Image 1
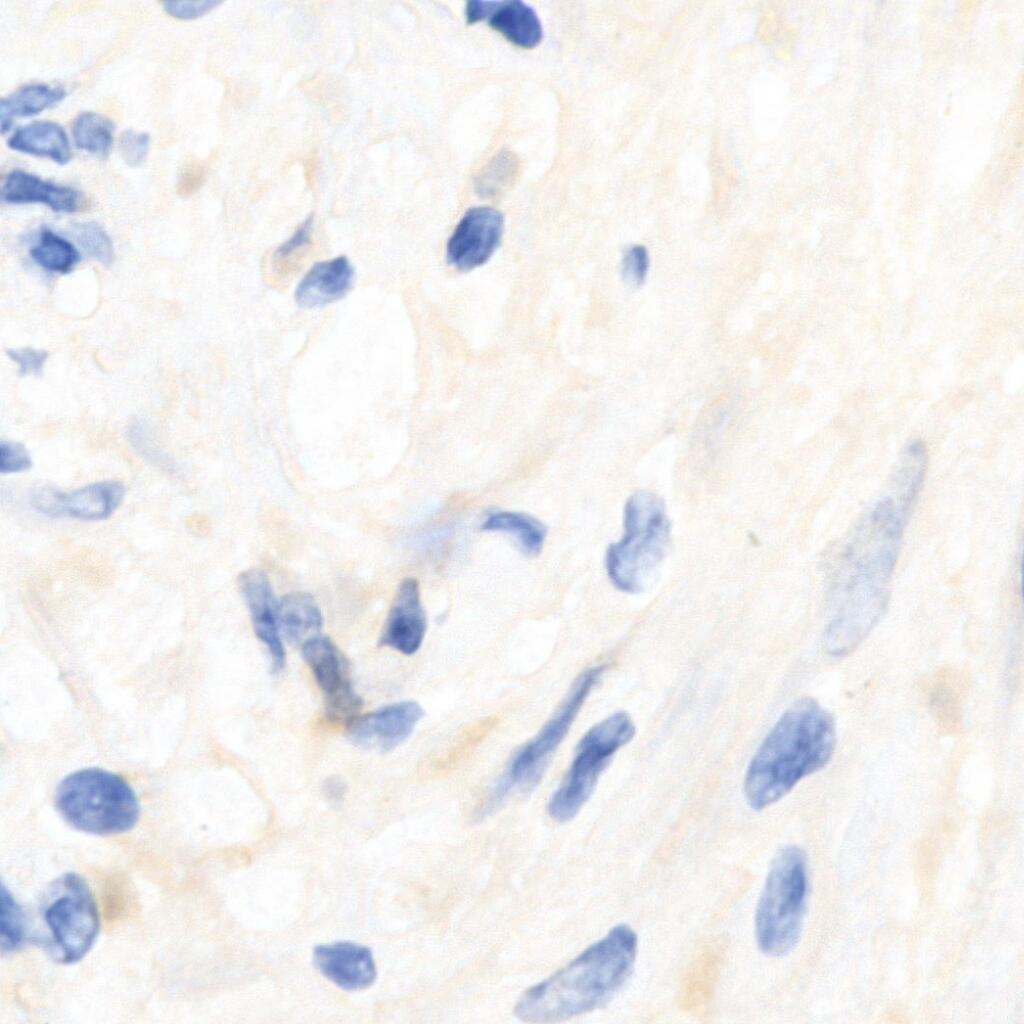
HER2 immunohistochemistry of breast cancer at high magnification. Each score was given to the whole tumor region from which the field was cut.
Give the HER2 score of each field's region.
HER2 score of the region: 0, negative.
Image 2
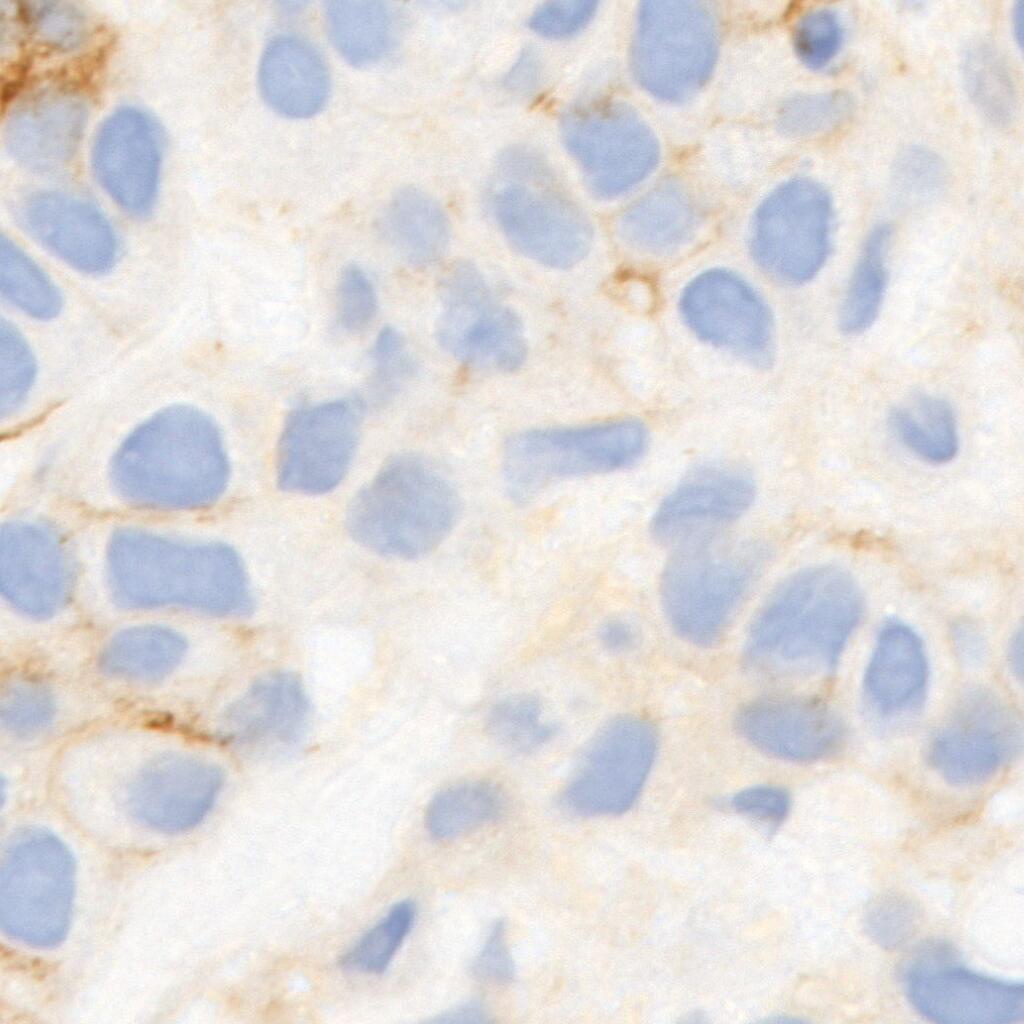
The region is negative for HER2 by immunohistochemistry (score 1+).